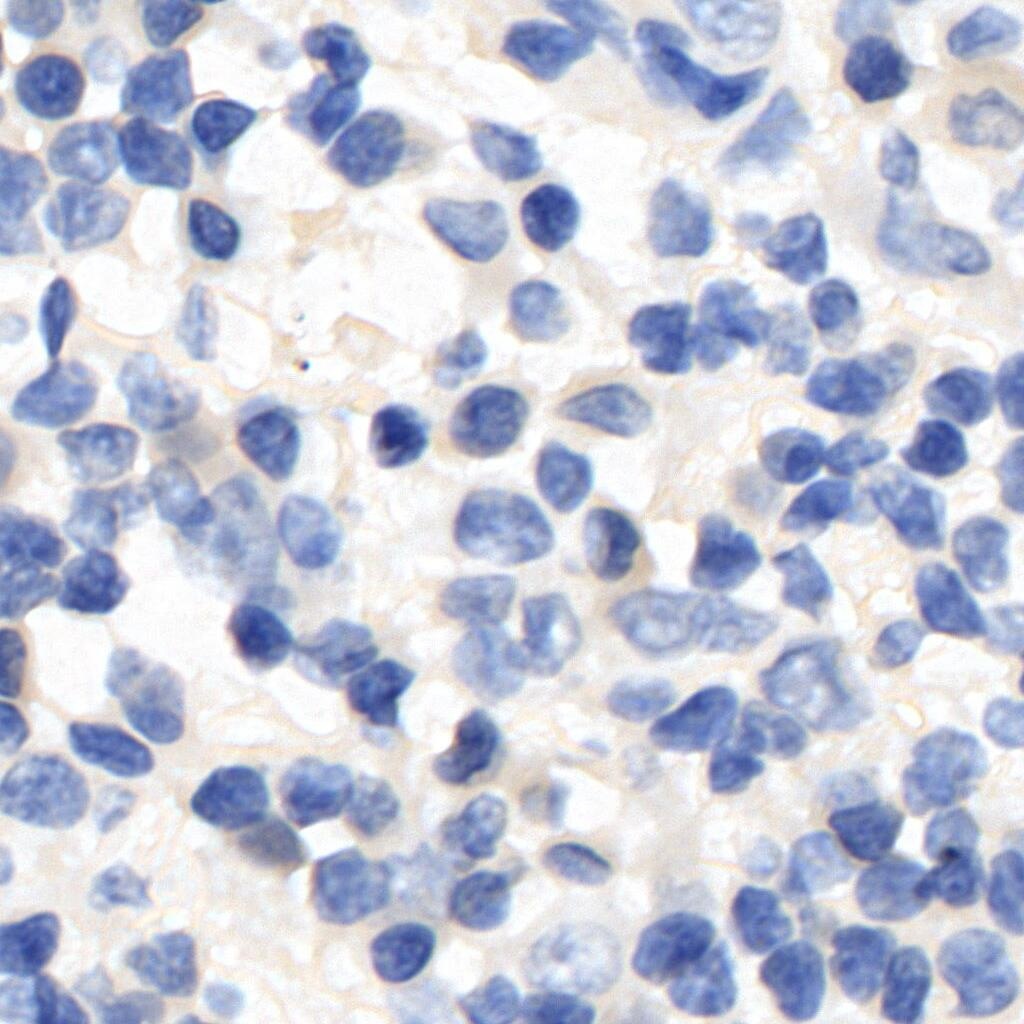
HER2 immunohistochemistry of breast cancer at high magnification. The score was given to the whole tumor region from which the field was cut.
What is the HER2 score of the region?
IHC score of the tumor region: 0, negative. One field does not decide a patient's score, which is read over all tumor cells in the specimen.